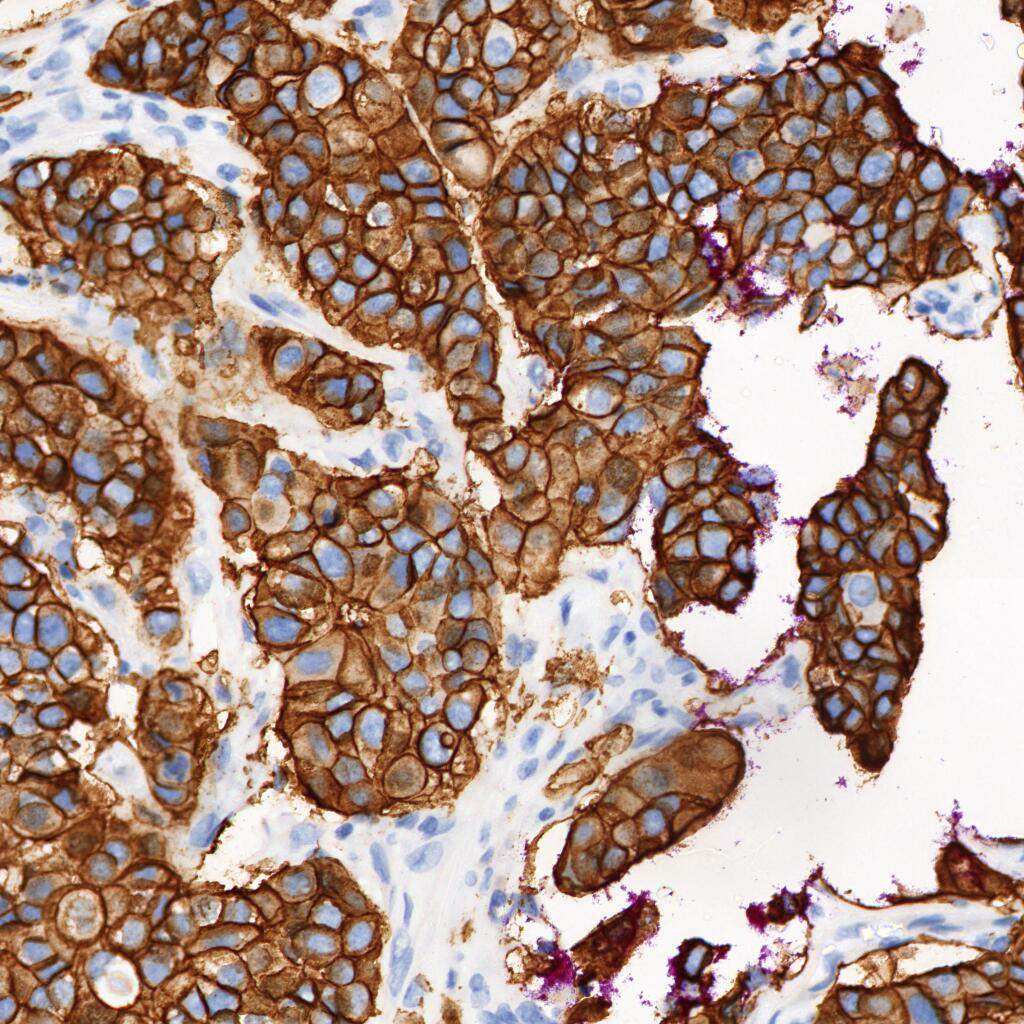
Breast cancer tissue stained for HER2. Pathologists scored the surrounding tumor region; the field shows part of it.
Region's HER2 IHC score: 3+ (positive).